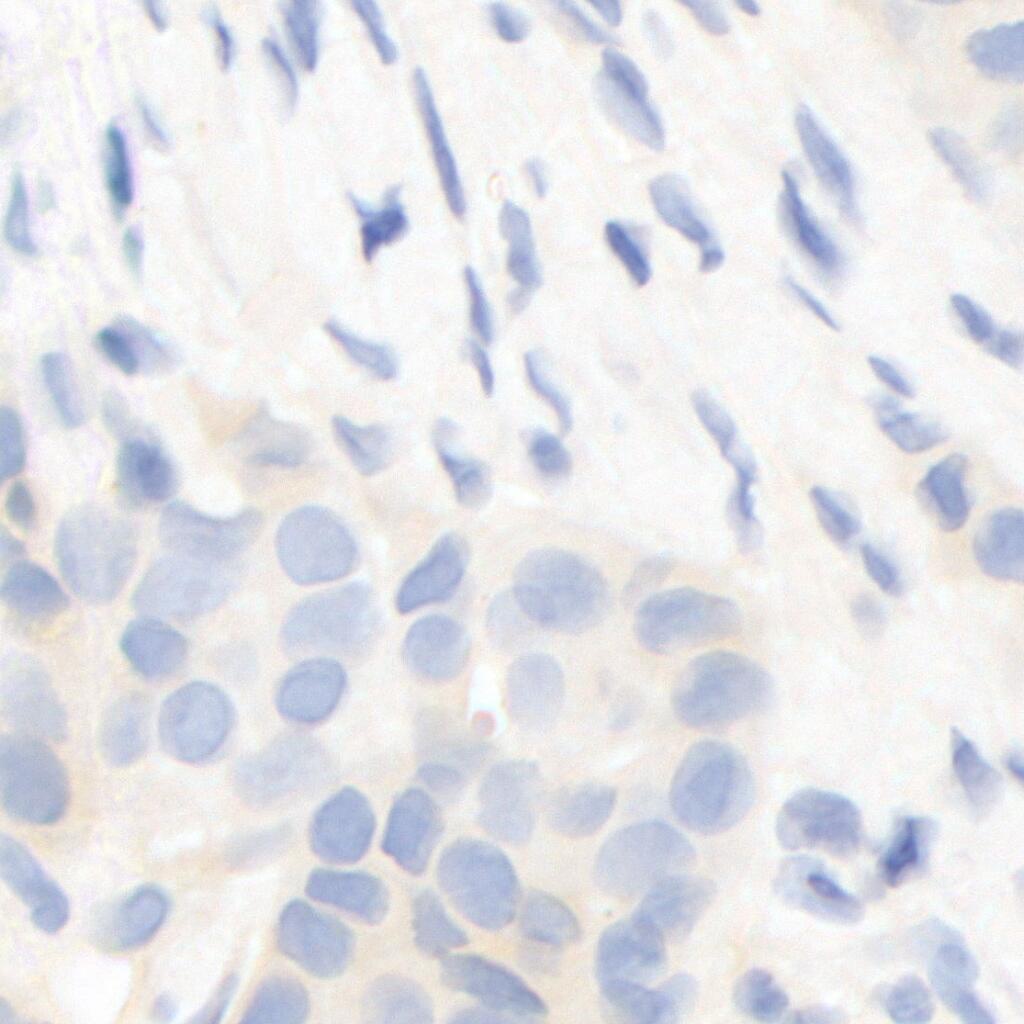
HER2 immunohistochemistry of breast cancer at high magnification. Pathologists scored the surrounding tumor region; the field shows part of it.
HER2 score of the region: 0, negative.